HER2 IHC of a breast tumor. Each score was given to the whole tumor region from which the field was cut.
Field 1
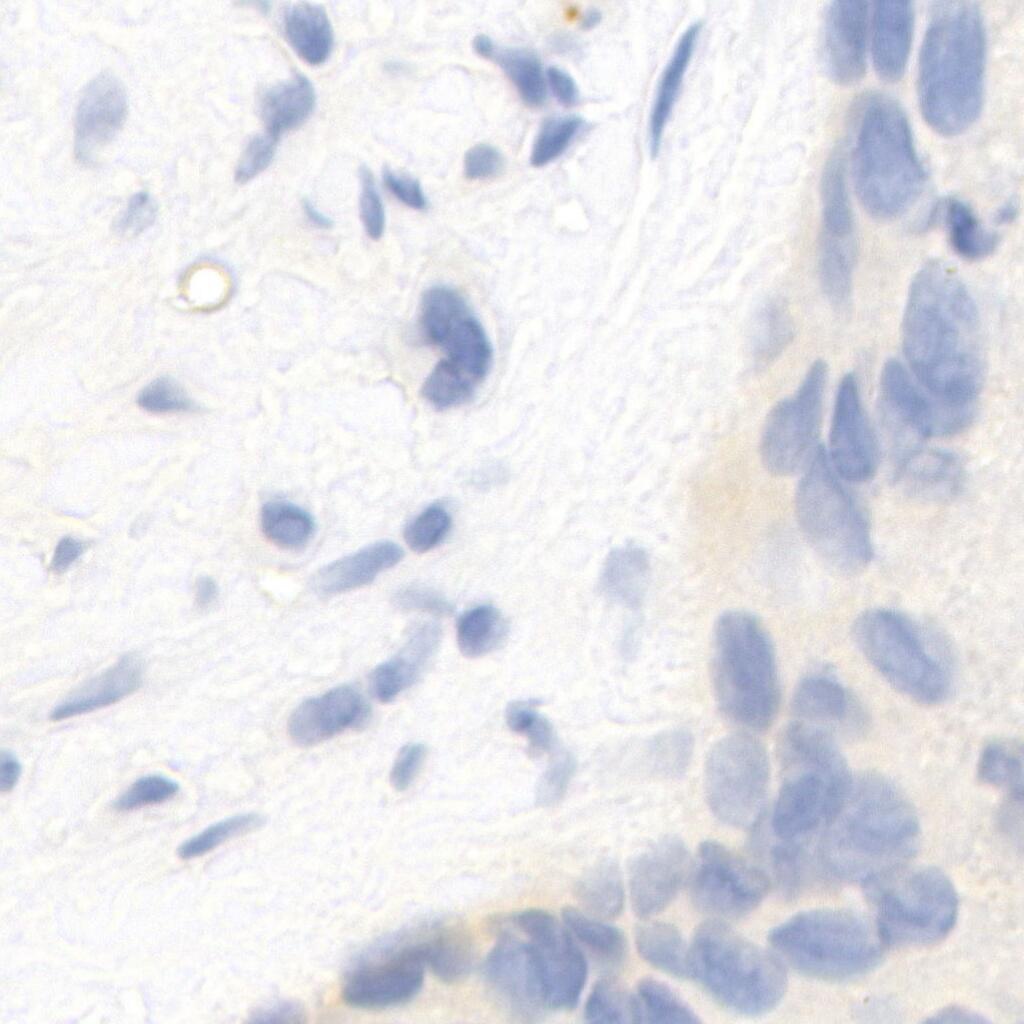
The region is negative for HER2 by immunohistochemistry (score 0).
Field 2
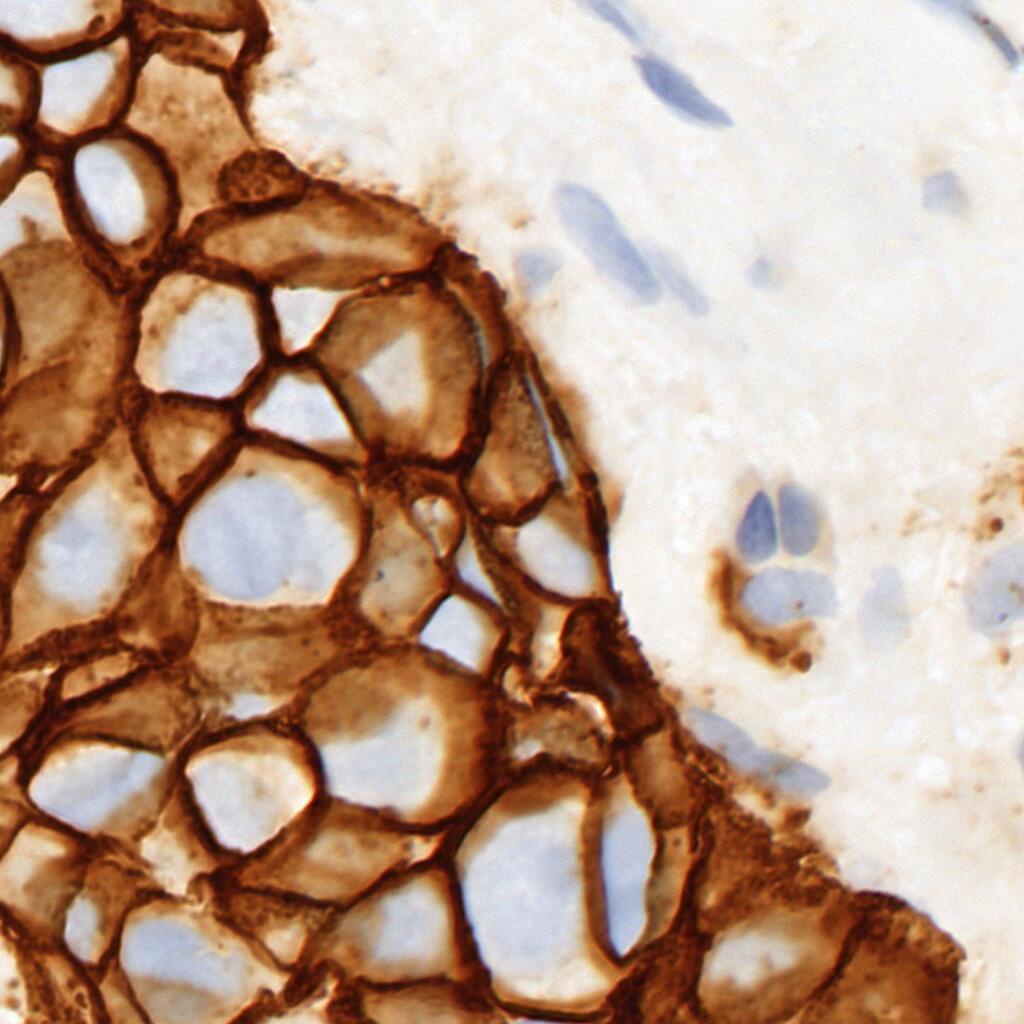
HER2 score of the region: 3+, positive.